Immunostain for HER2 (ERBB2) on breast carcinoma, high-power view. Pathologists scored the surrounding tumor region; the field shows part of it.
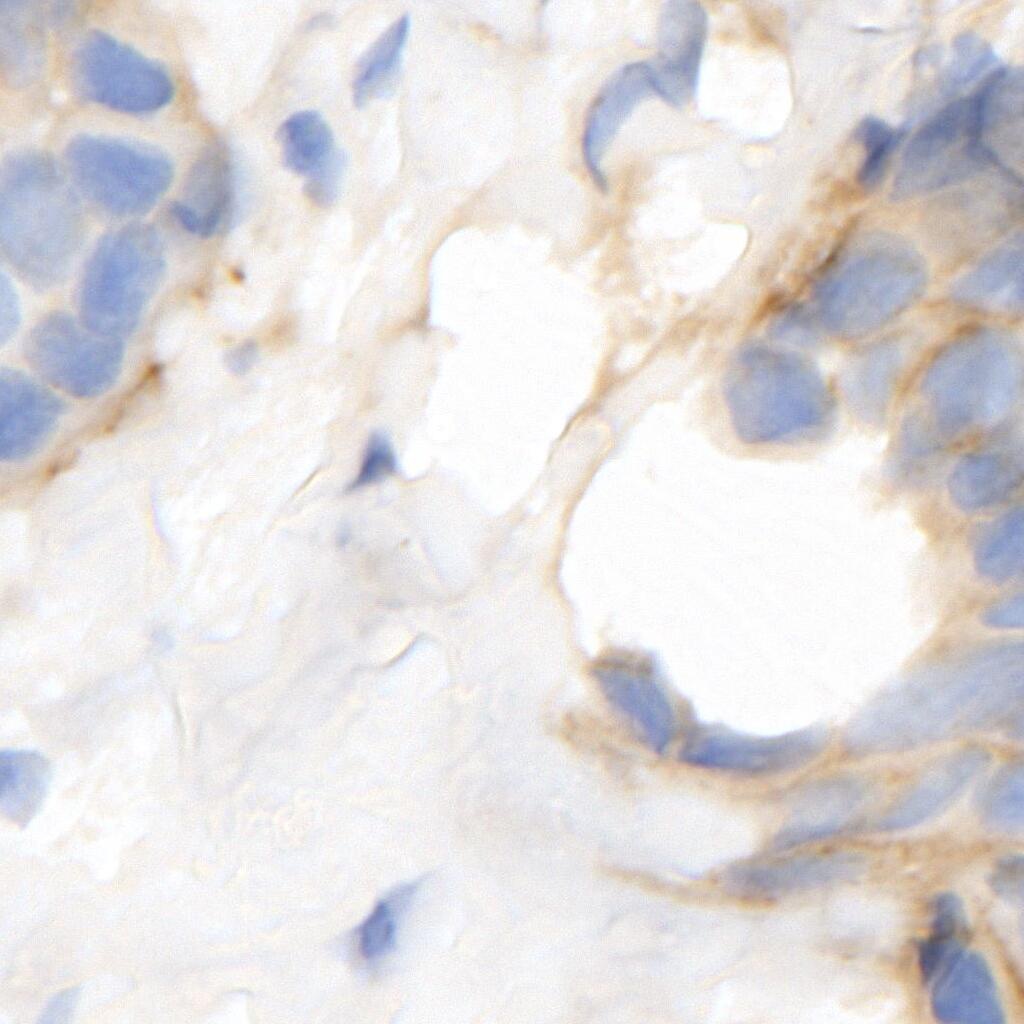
{"region_her2_score": "1+", "interpretation": "negative"}